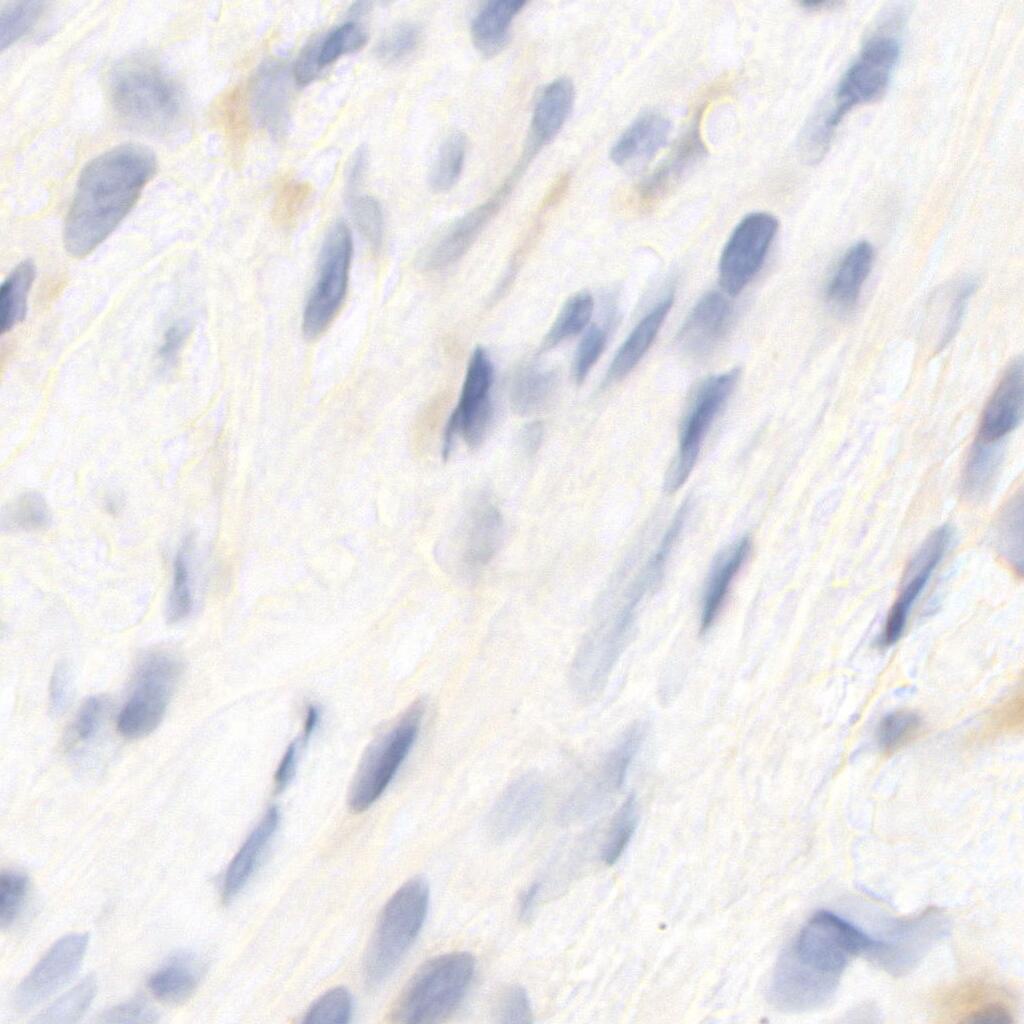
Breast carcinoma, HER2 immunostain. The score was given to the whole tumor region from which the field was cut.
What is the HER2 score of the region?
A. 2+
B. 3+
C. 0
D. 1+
C. 0